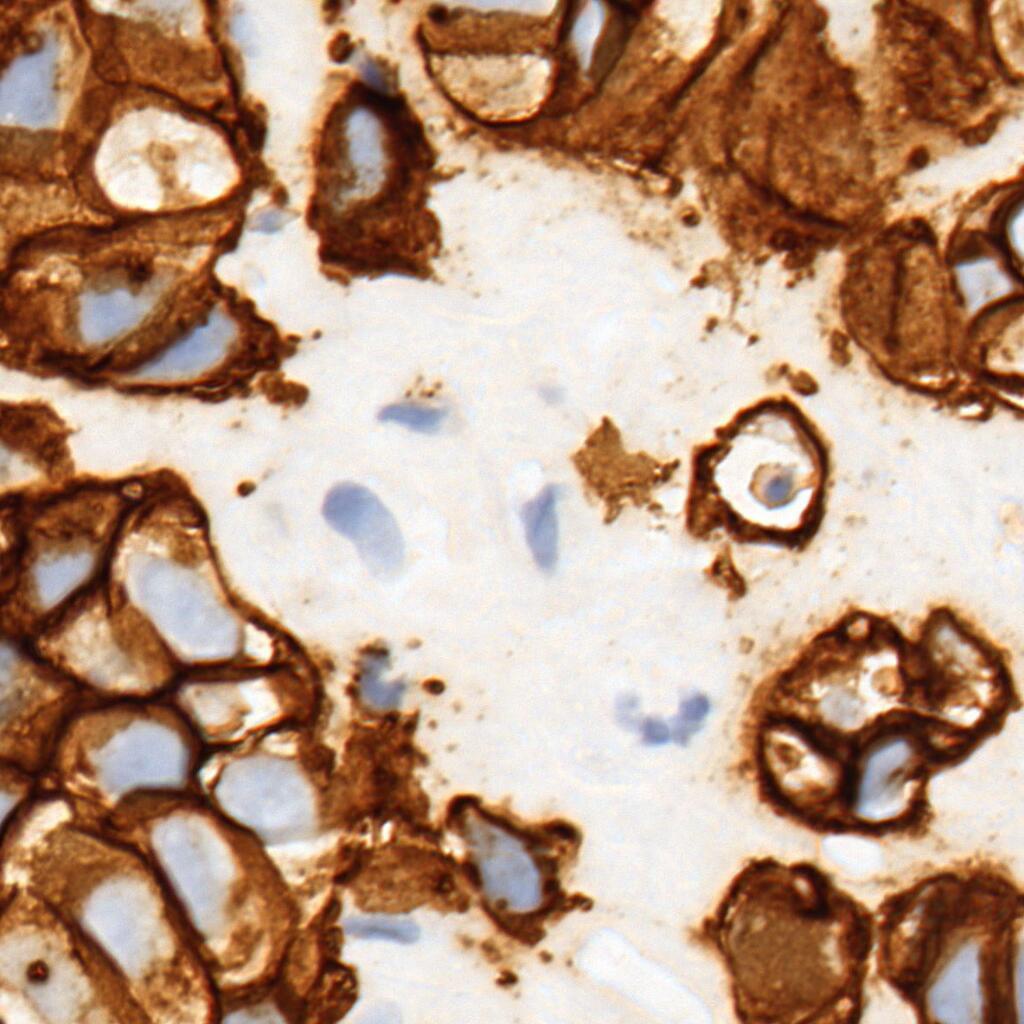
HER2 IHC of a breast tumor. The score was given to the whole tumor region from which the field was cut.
HER2 score of the region: 3+, positive. This score means intense, complete circumferential membrane staining in over 10% of tumor cells. A patient's HER2 score is read over the whole tumor, not one field.